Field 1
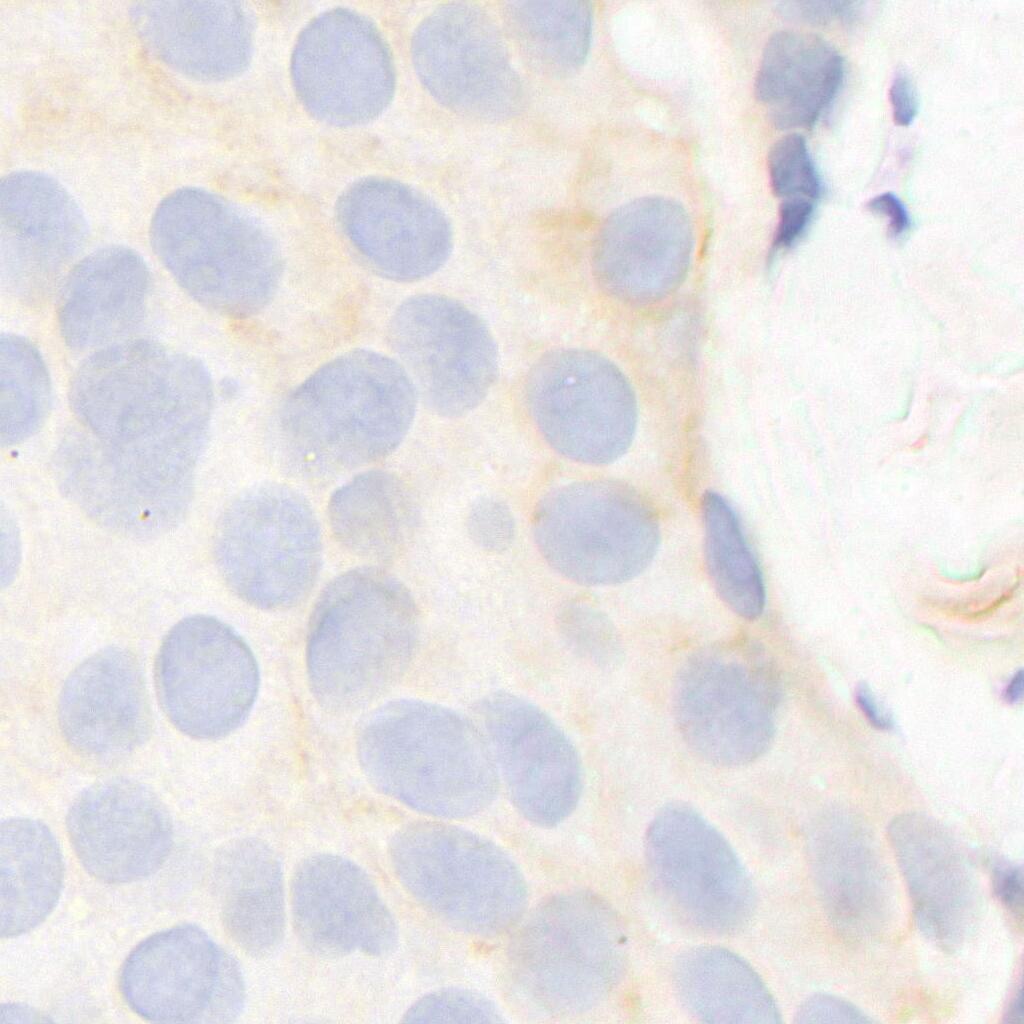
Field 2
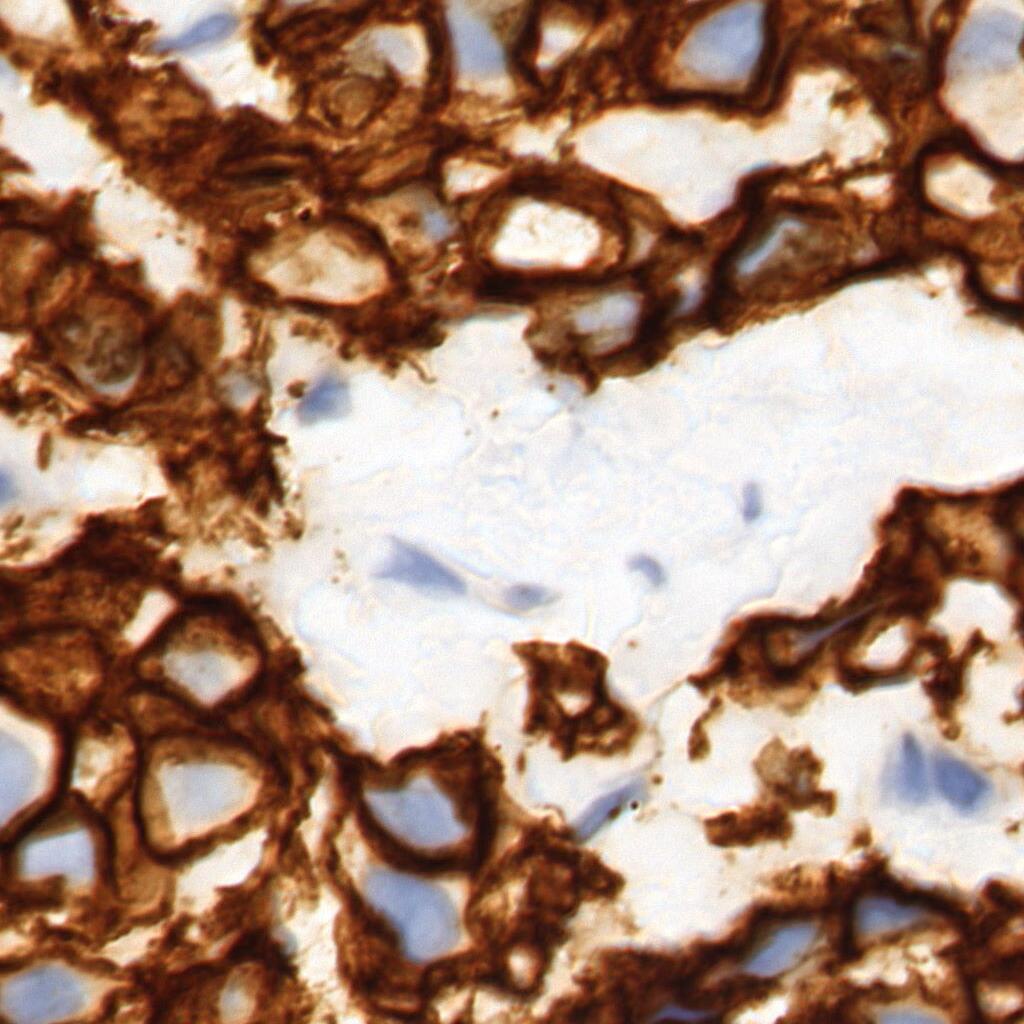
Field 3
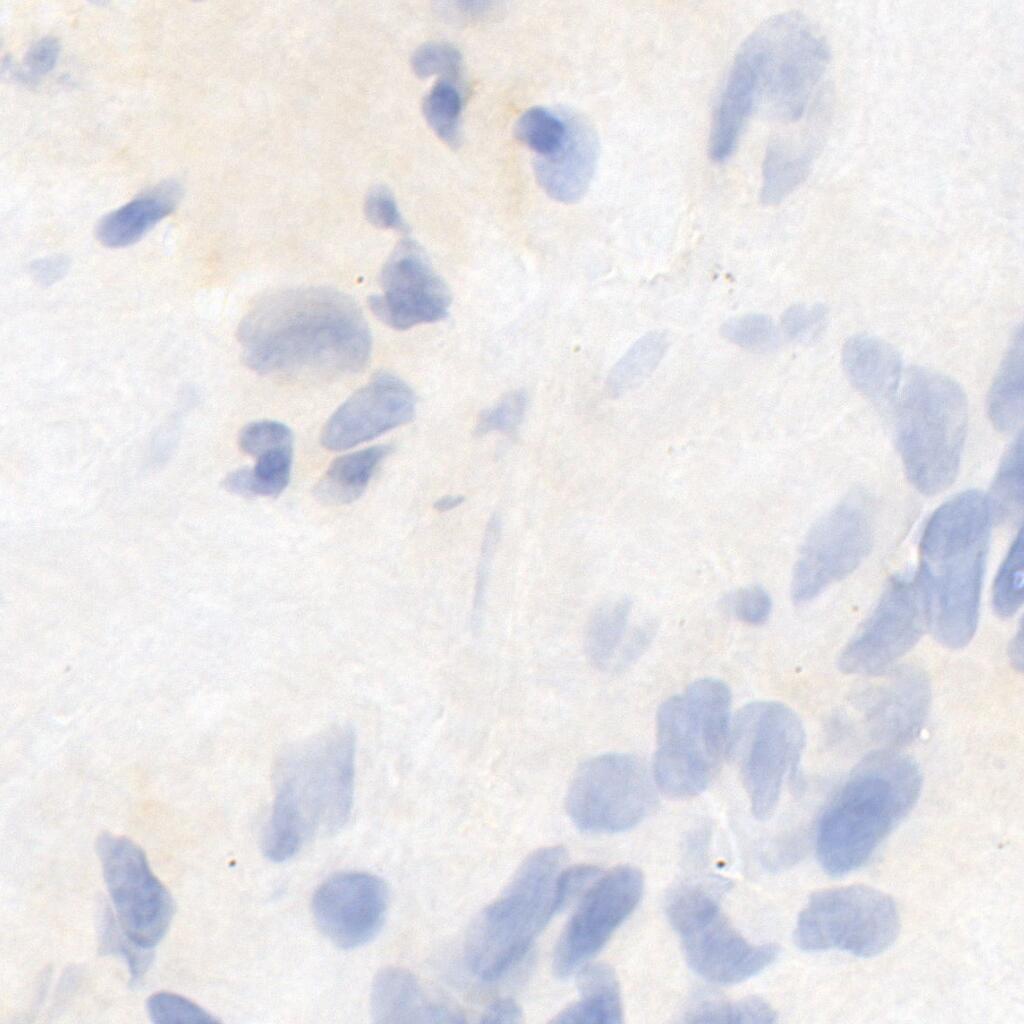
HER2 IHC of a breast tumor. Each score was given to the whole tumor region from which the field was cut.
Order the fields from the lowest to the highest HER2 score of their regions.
Field 3 (0), Field 1 (1+), Field 2 (3+).
Field 1: negative.
Field 2: positive.
Field 3: negative.